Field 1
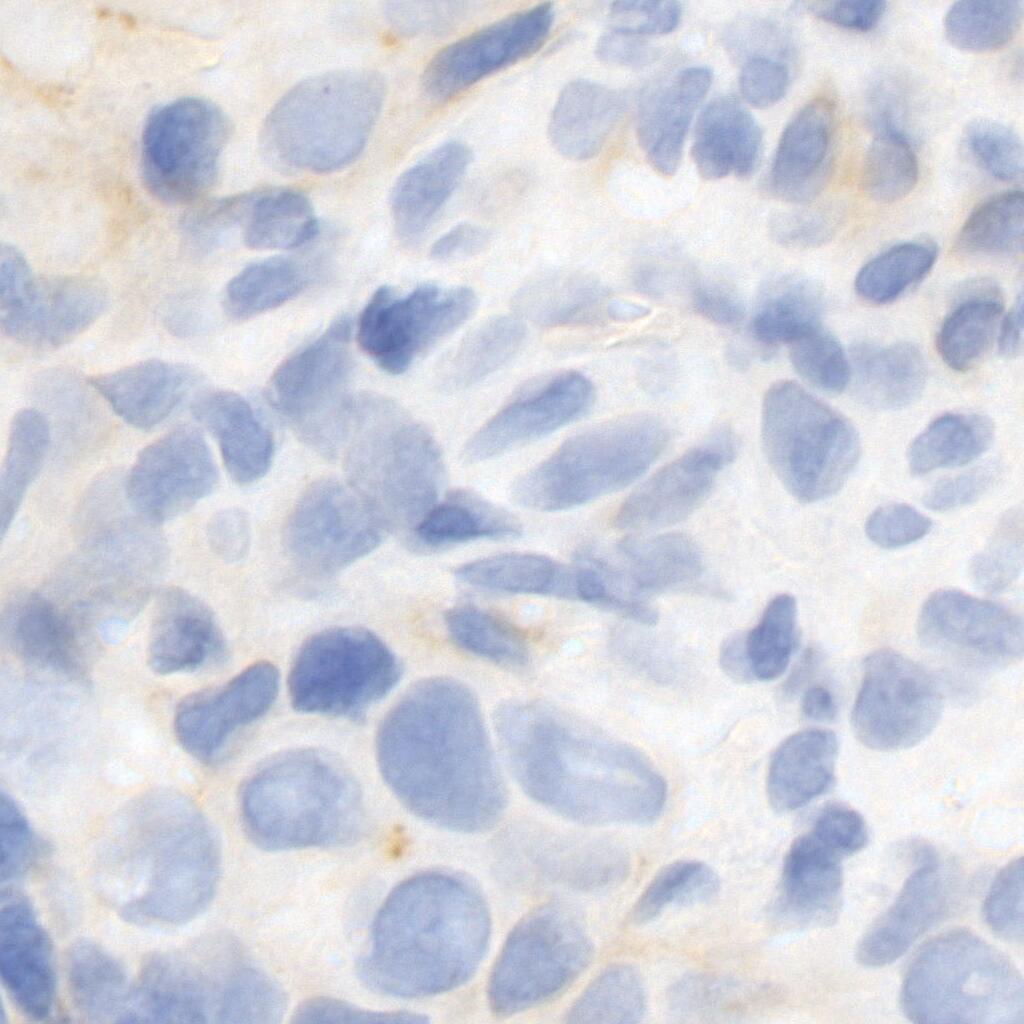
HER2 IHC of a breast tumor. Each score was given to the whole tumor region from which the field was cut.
Region's HER2 IHC score: 0
Interpretation: negative
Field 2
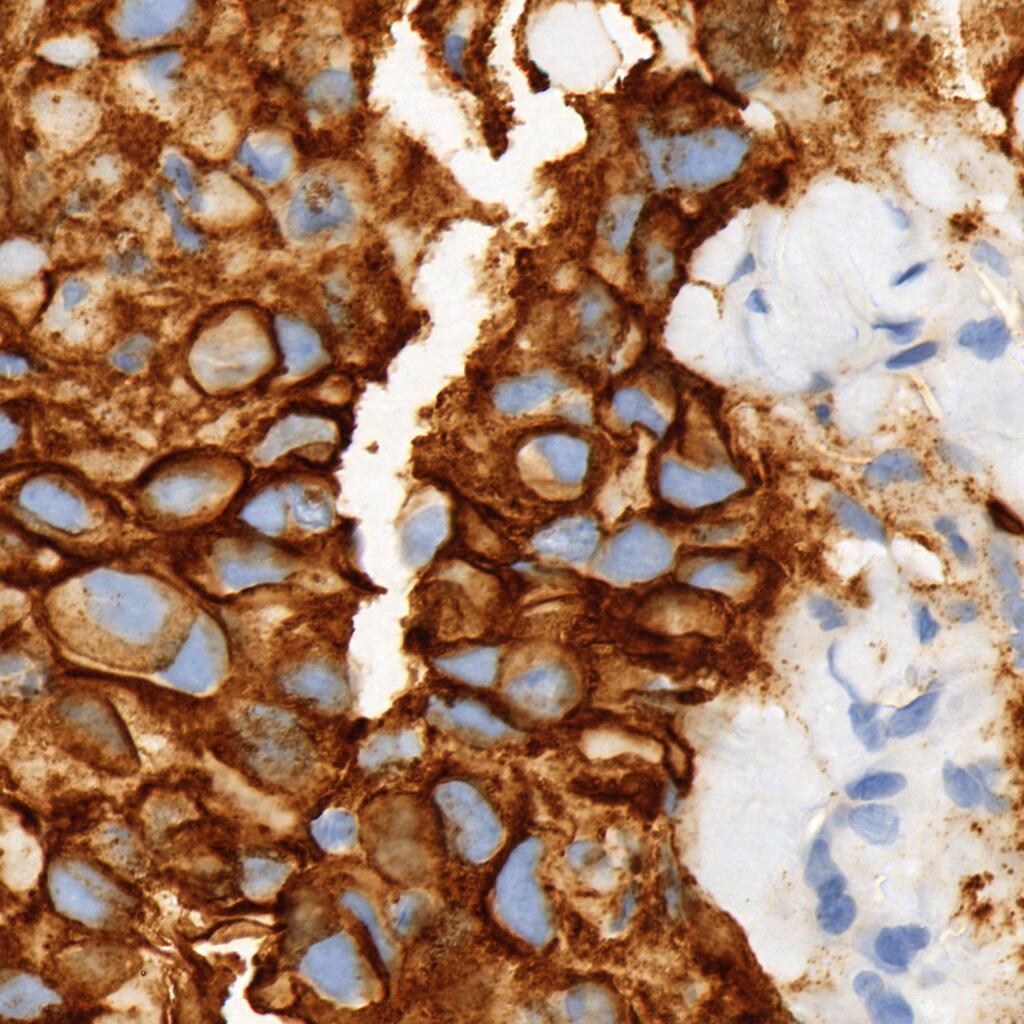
IHC score of the tumor region: 3+
Interpretation: positive
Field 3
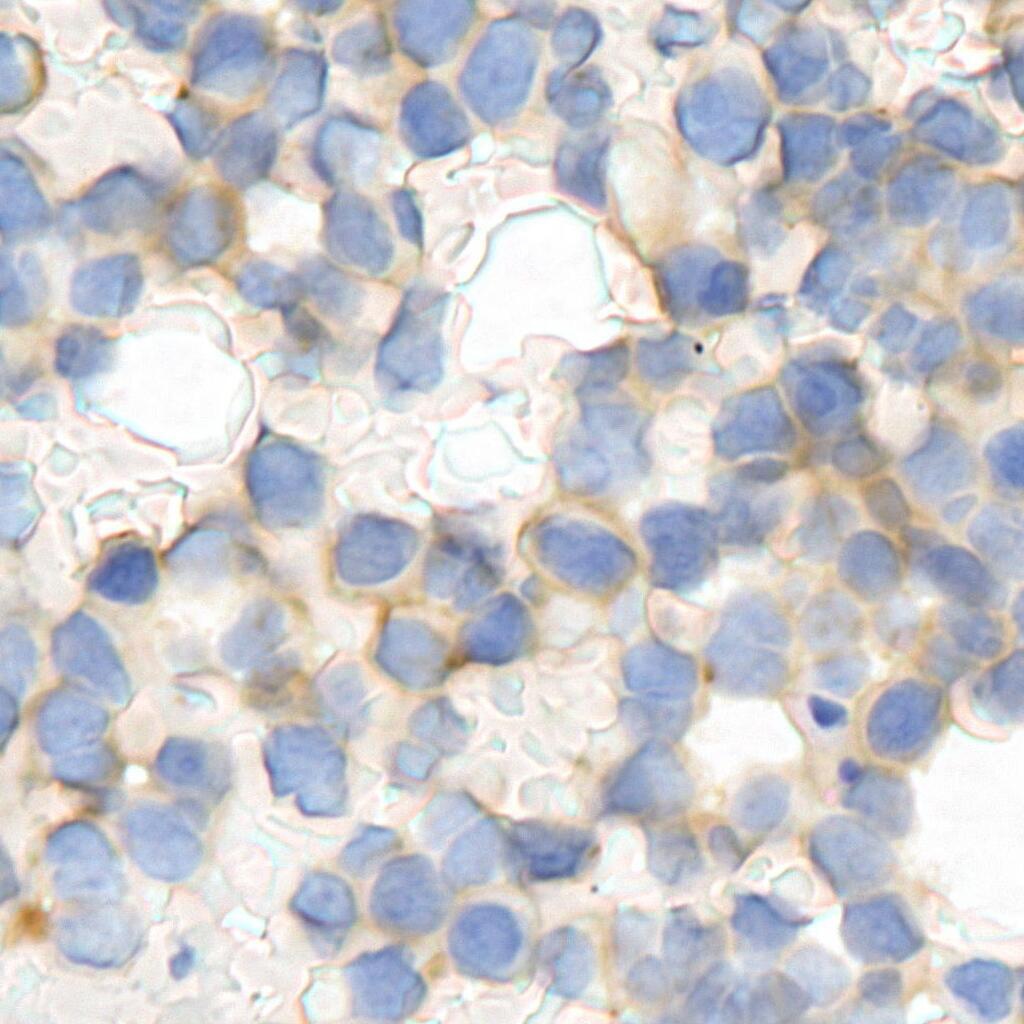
IHC score of the tumor region: 1+
Interpretation: negative